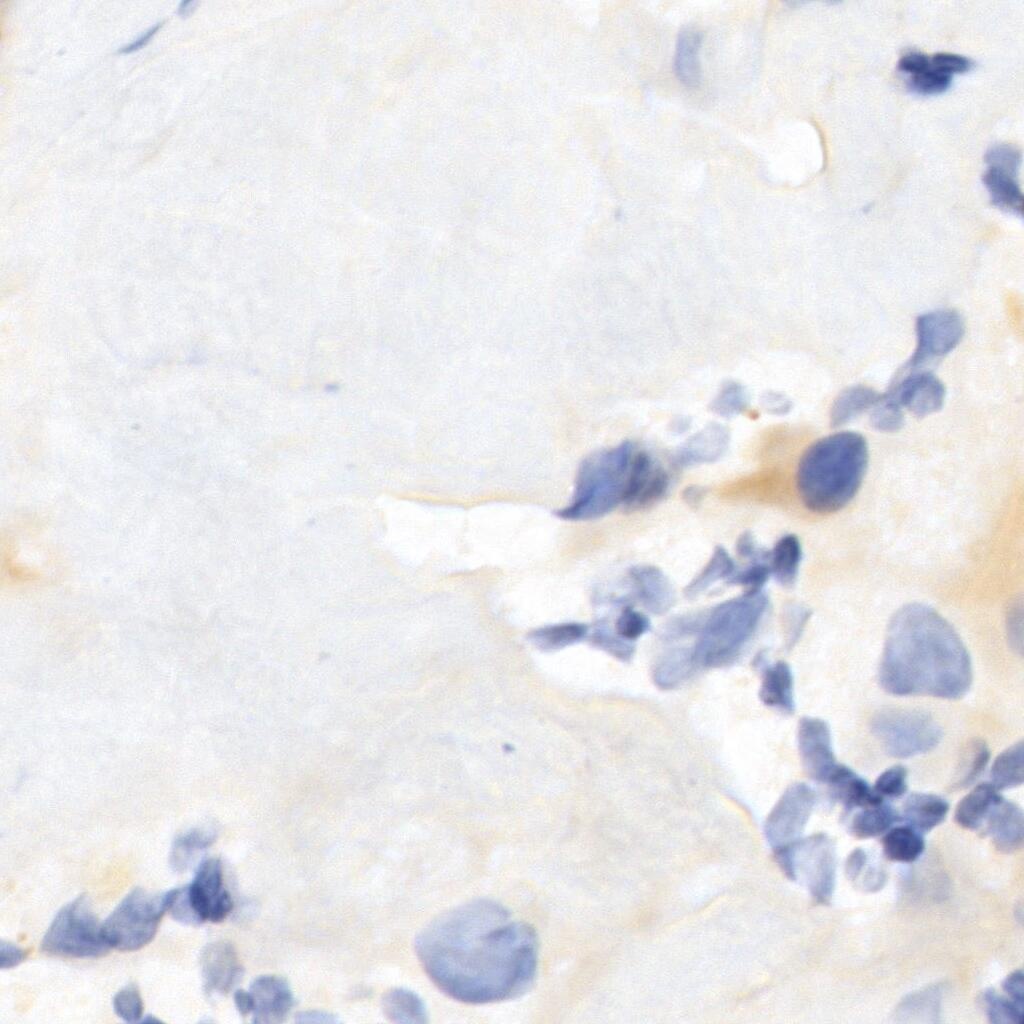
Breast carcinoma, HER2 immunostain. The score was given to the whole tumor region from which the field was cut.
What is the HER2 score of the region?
The region is negative for HER2 by immunohistochemistry (score 0).